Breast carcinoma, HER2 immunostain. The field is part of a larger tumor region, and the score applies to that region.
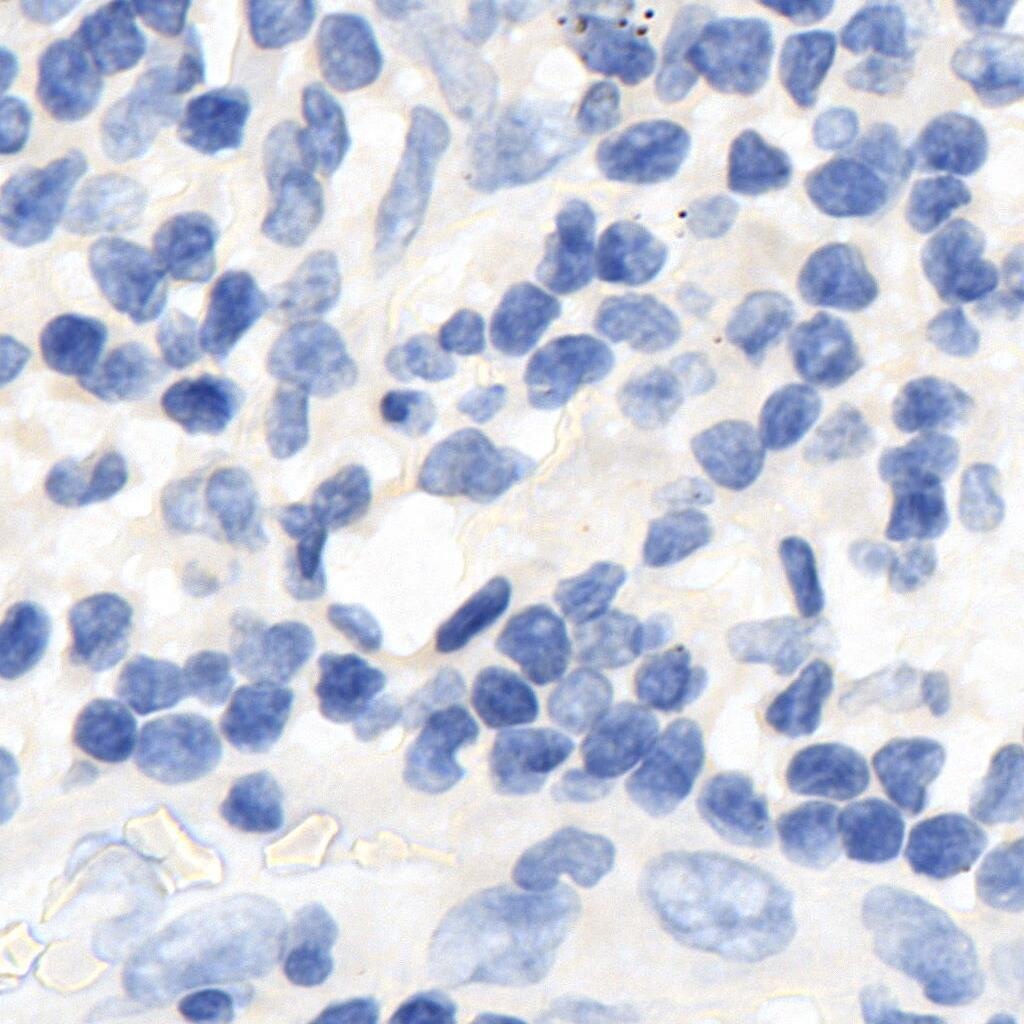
Region's HER2 IHC score: 0
Interpretation: negative